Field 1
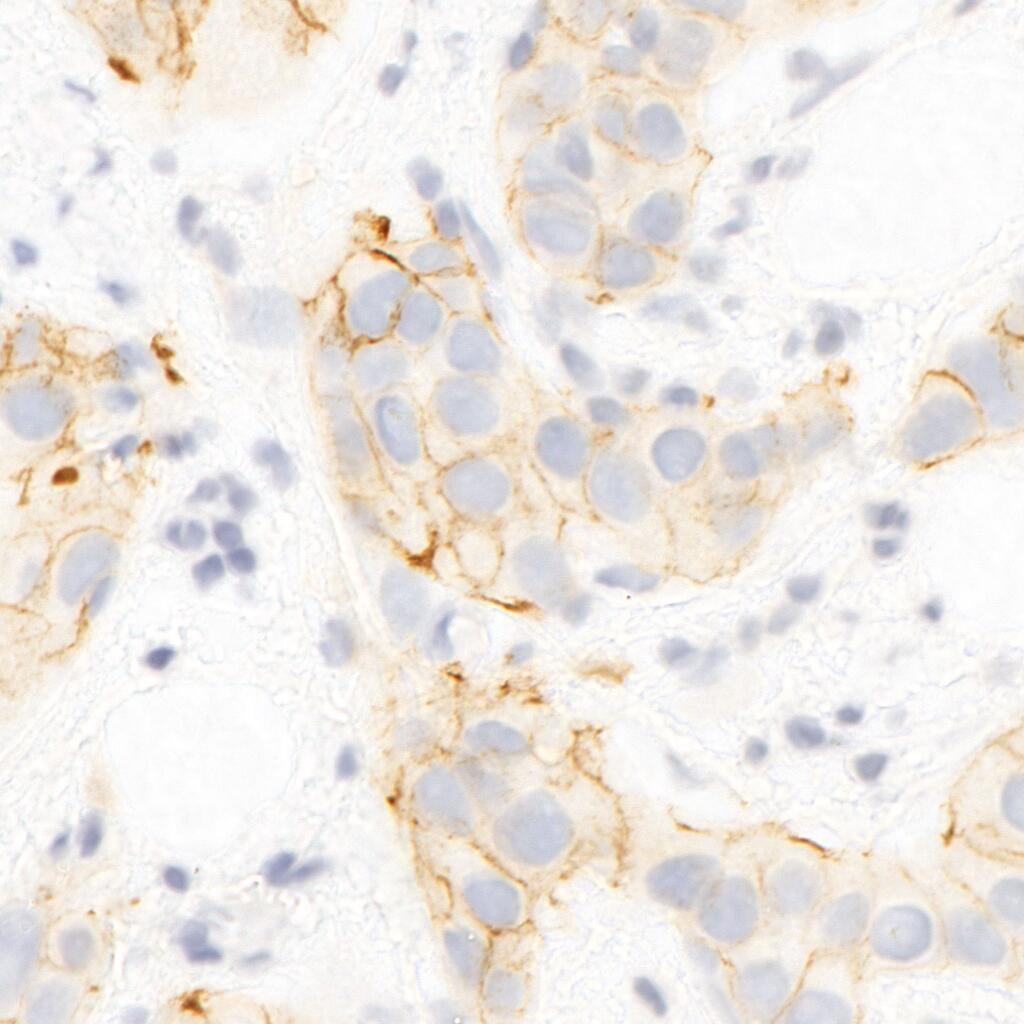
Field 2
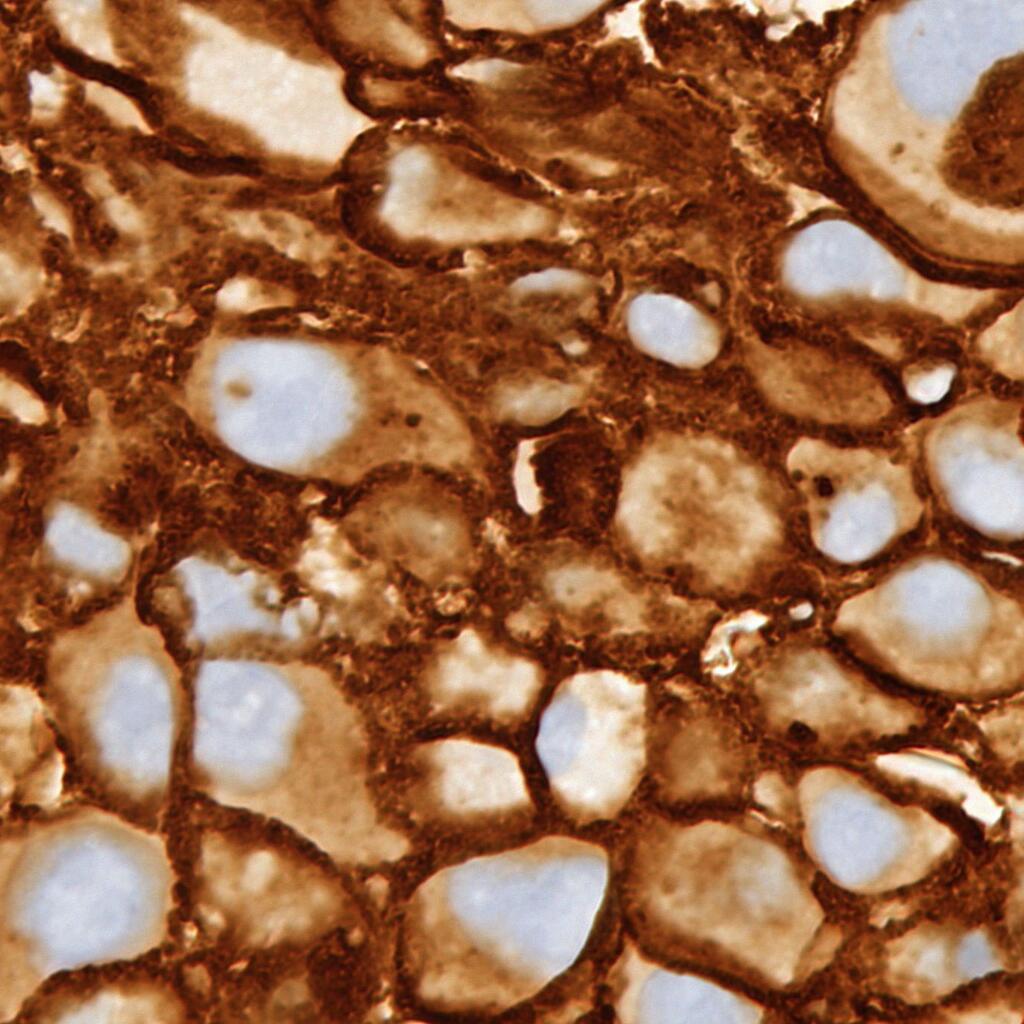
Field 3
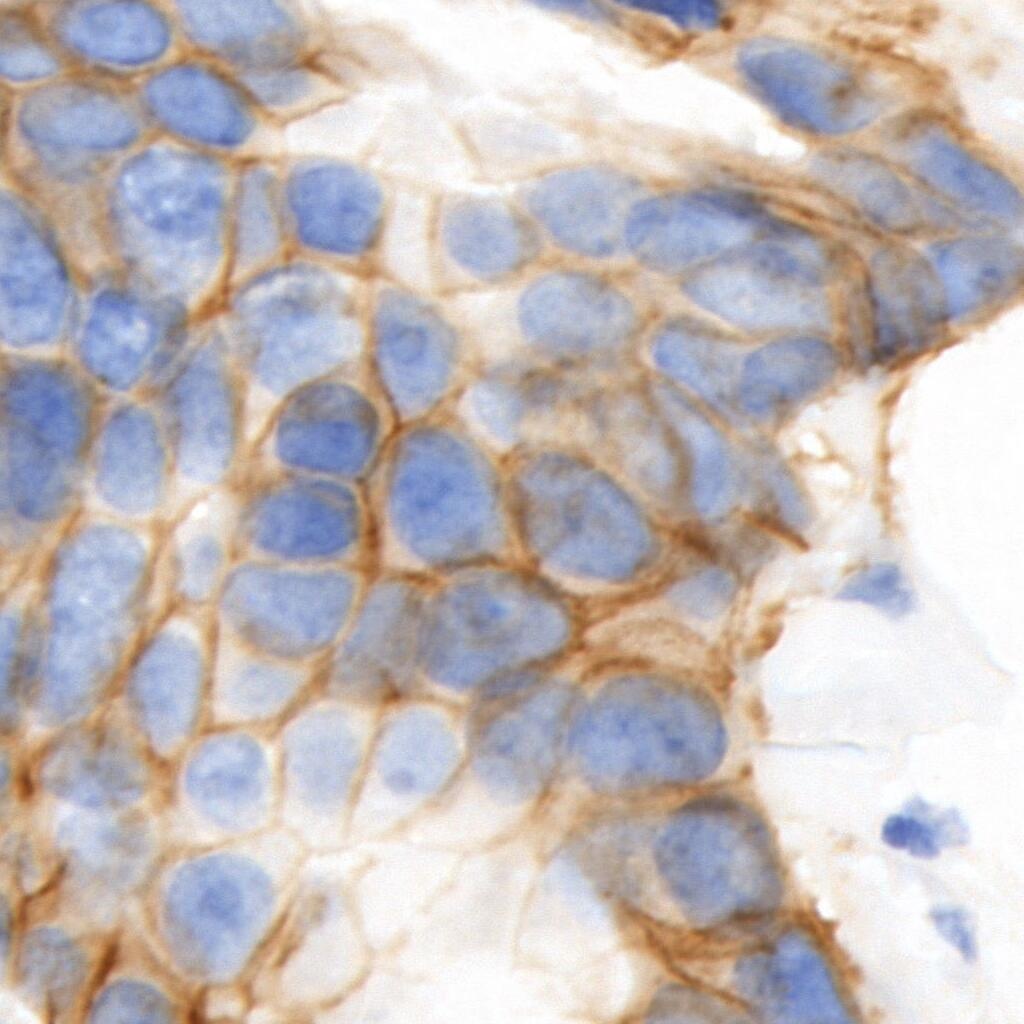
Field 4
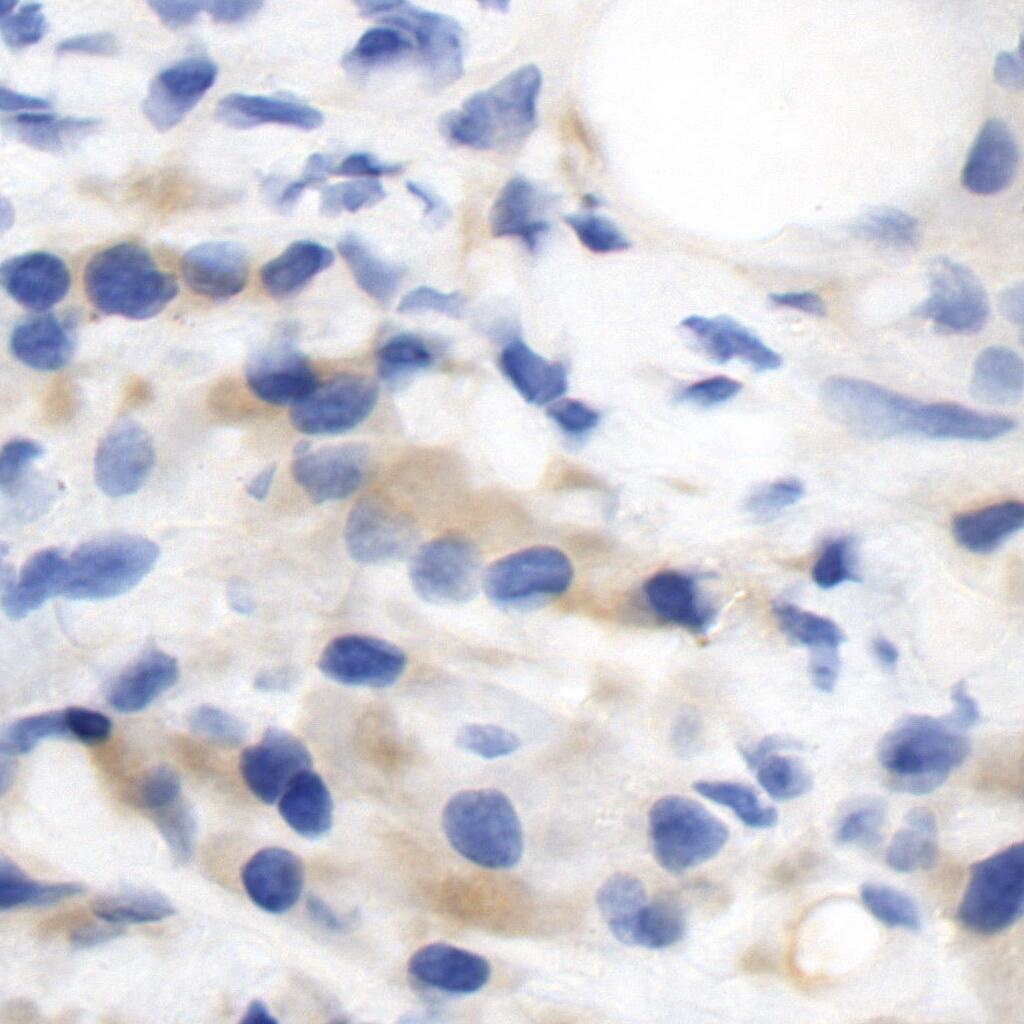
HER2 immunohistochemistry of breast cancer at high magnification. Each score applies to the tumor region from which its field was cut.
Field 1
Region's HER2 IHC score: 1+
Interpretation: negative
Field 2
Region's HER2 IHC score: 3+
Interpretation: positive
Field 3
HER2 score of the region: 2+
Interpretation: equivocal
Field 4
IHC score of the tumor region: 0
Interpretation: negative